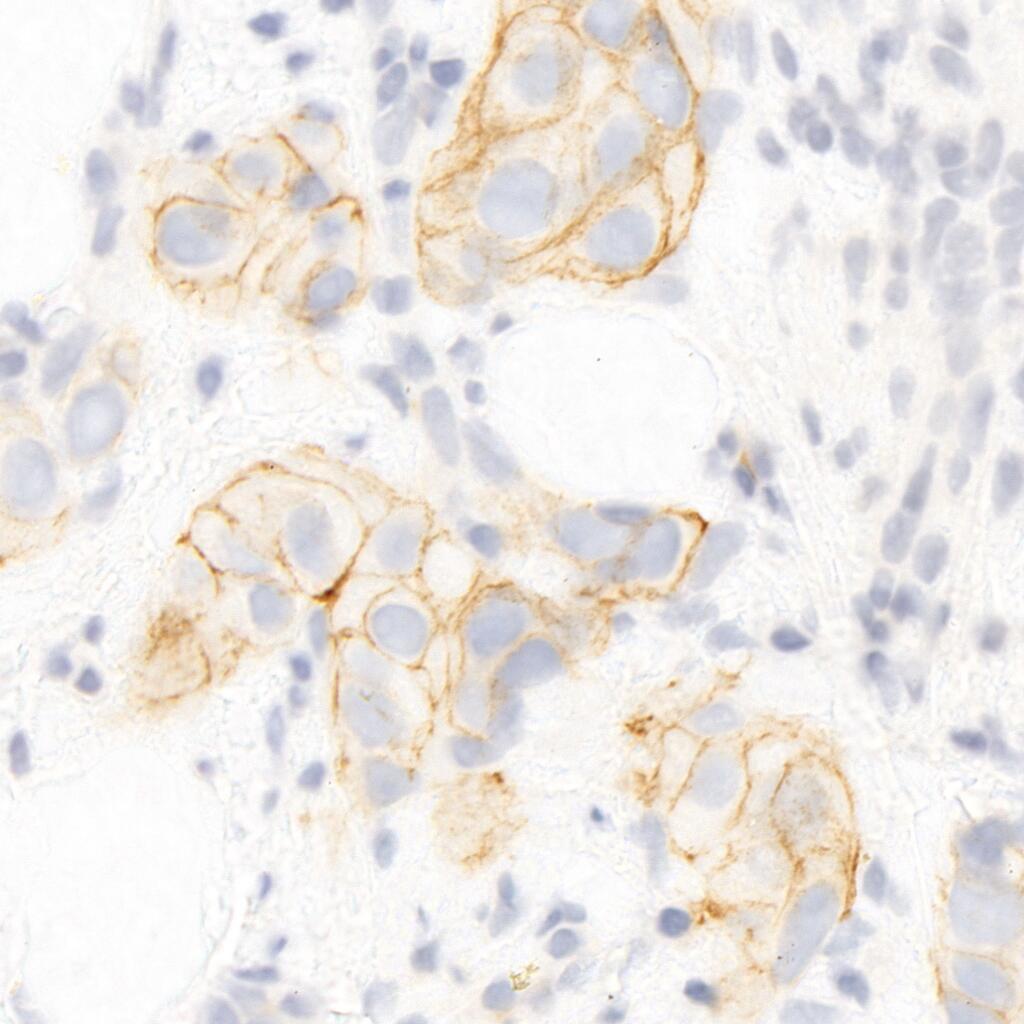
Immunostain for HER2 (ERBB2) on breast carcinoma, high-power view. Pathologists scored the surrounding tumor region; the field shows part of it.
{"region_her2_ihc_score": "1+", "interpretation": "negative"}